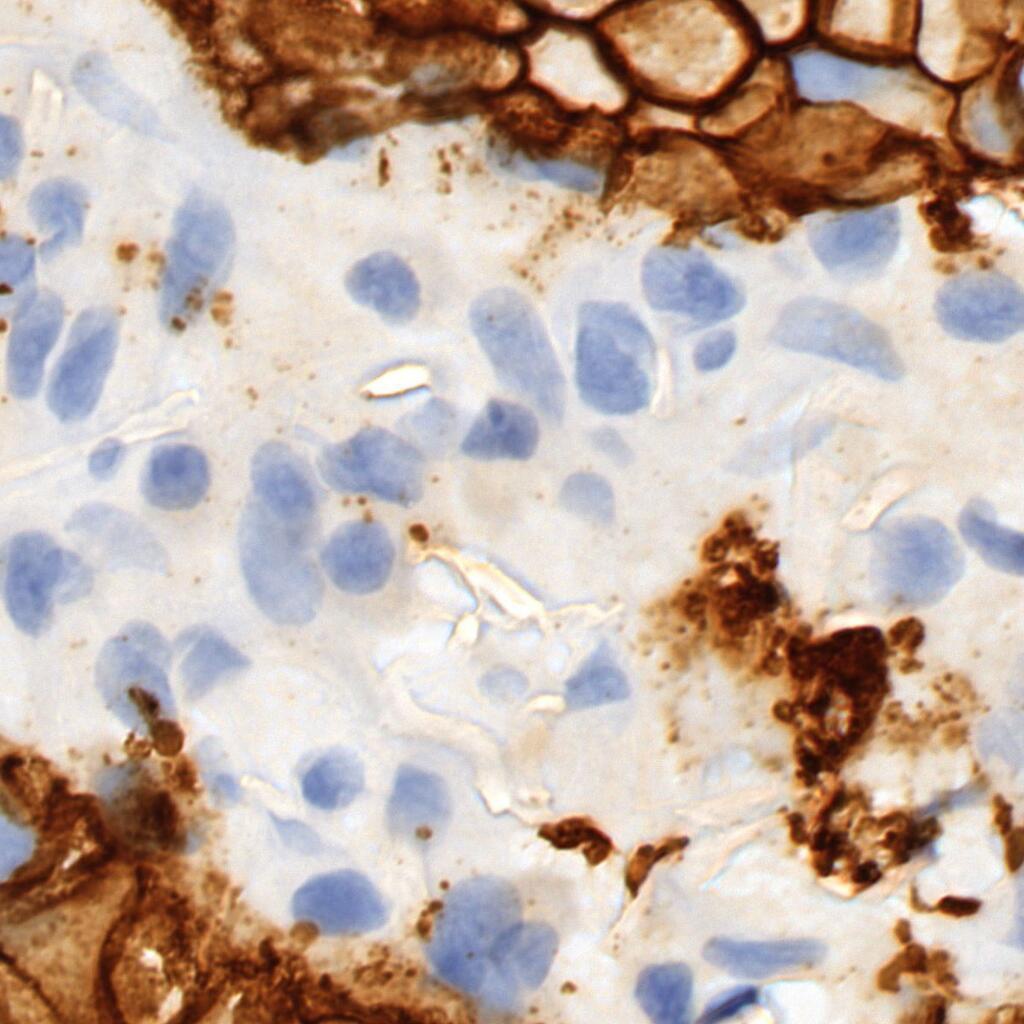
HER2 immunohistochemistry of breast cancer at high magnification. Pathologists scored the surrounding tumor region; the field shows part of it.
The region scores 3+, a score defined as strong, complete circumferential membrane staining in more than 10% of tumor cells. The result is positive.